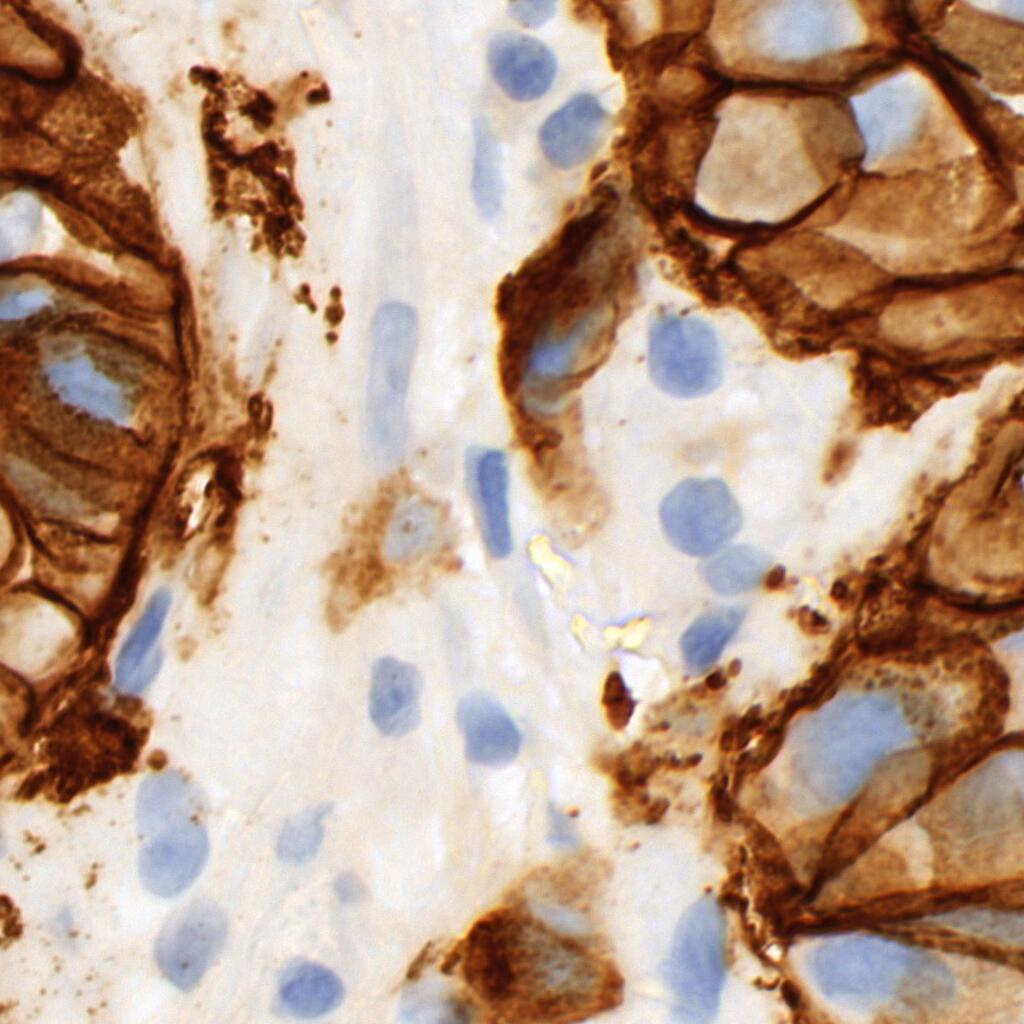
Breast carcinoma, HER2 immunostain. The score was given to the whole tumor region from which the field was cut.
IHC score of the tumor region: 3+, positive.